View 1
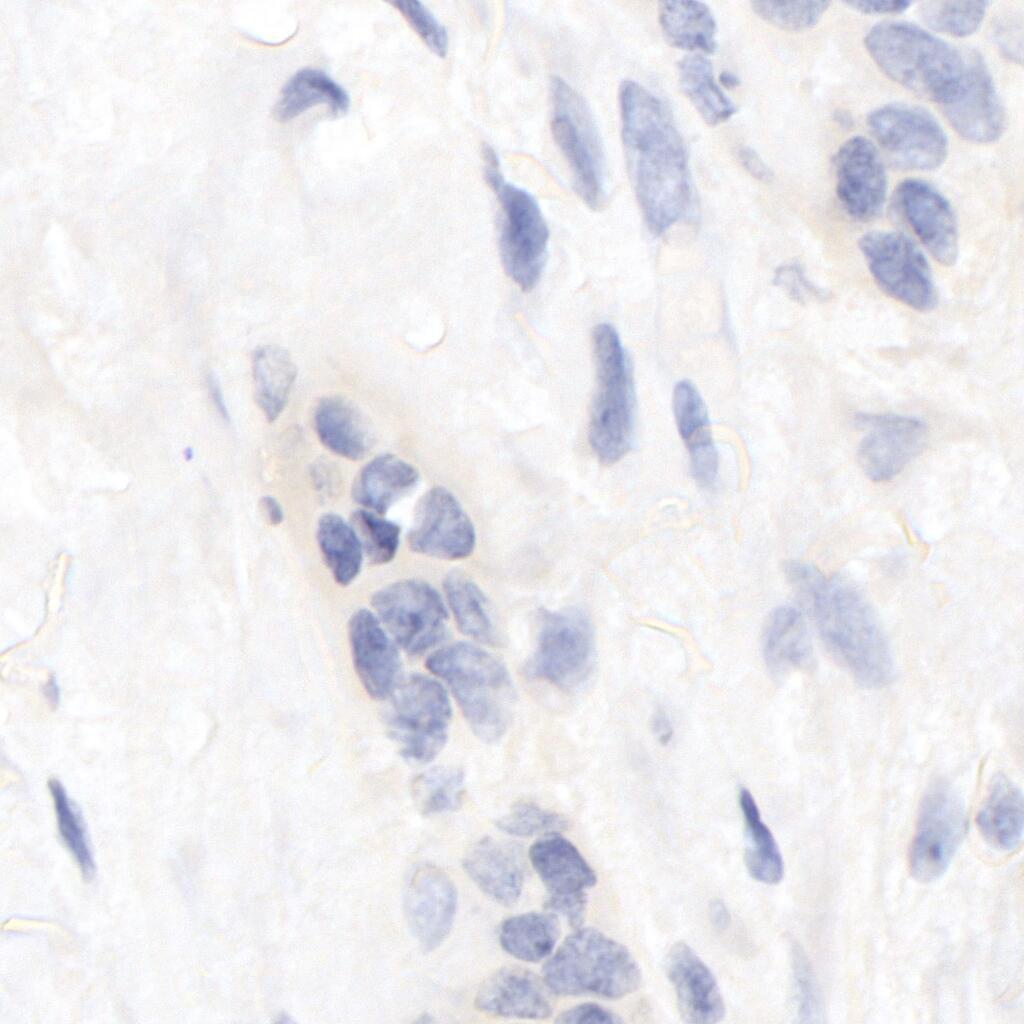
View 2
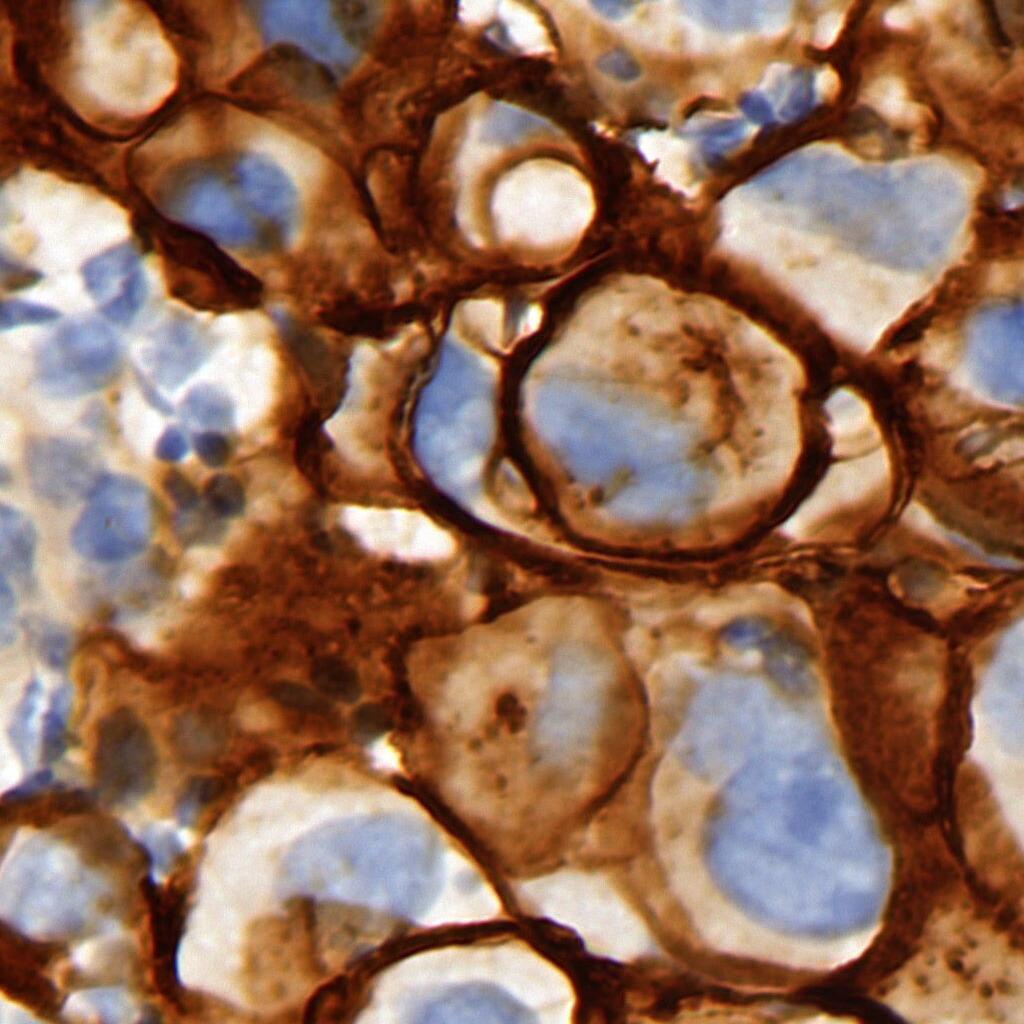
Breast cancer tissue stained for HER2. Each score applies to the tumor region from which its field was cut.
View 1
HER2 score of the region: 0 (negative). A patient's HER2 score is read over the whole tumor, not one field.
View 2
The region is positive for HER2 by immunohistochemistry (score 3+).